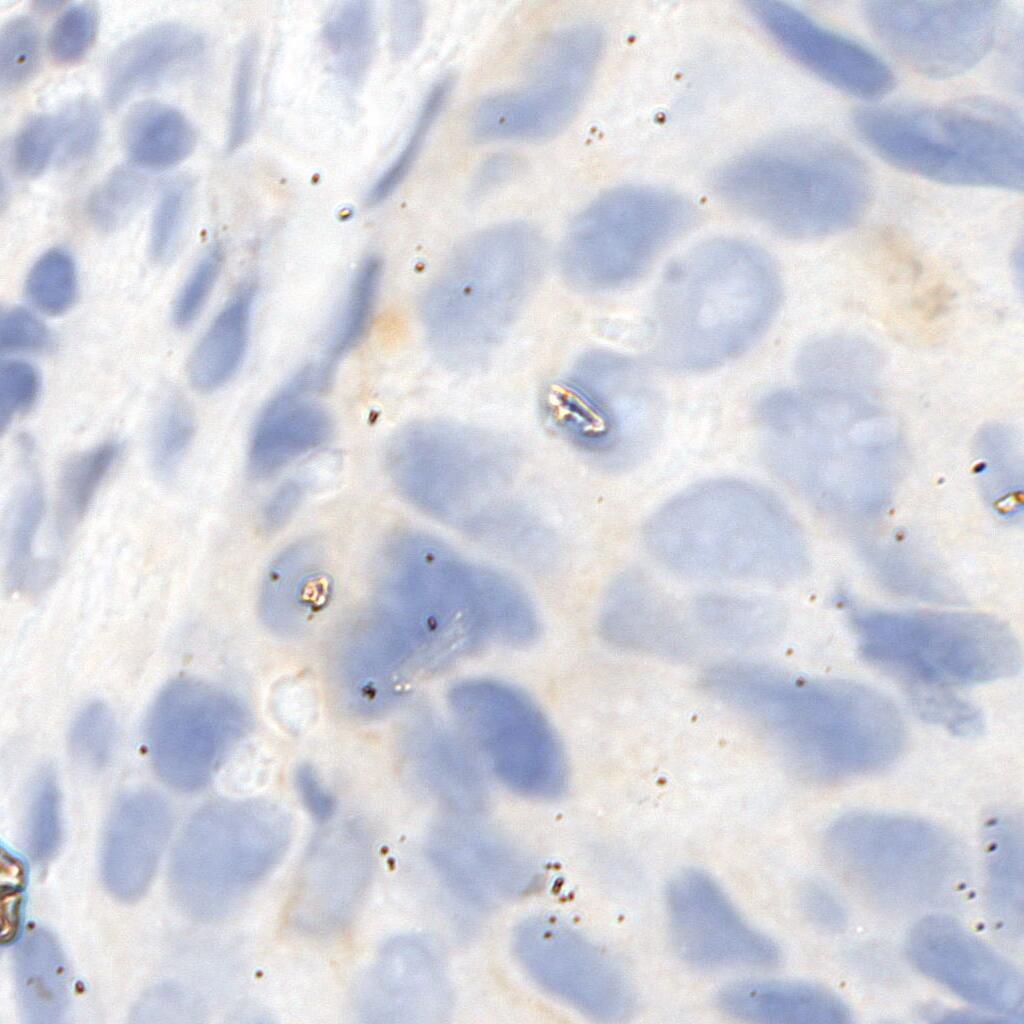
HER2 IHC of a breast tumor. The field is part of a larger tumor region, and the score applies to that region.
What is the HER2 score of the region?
The region is negative for HER2 by immunohistochemistry (score 0).